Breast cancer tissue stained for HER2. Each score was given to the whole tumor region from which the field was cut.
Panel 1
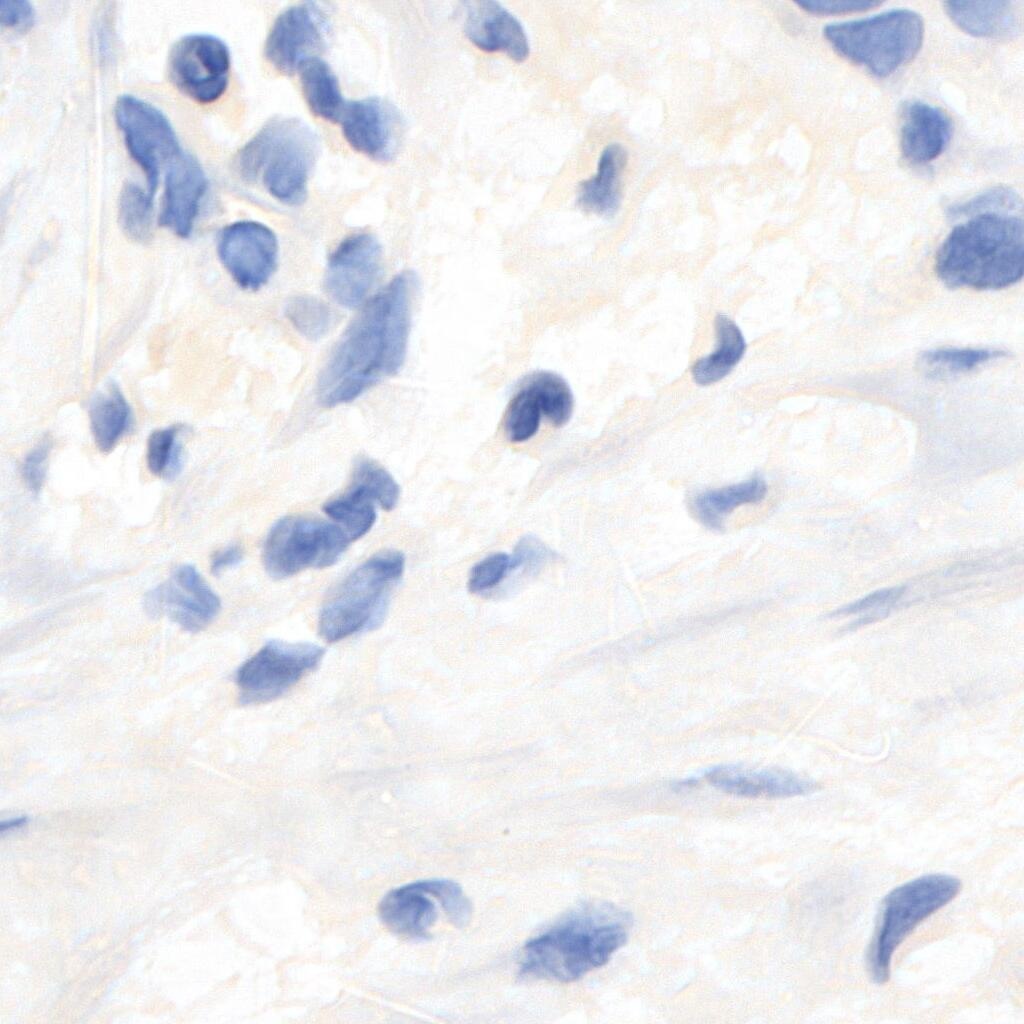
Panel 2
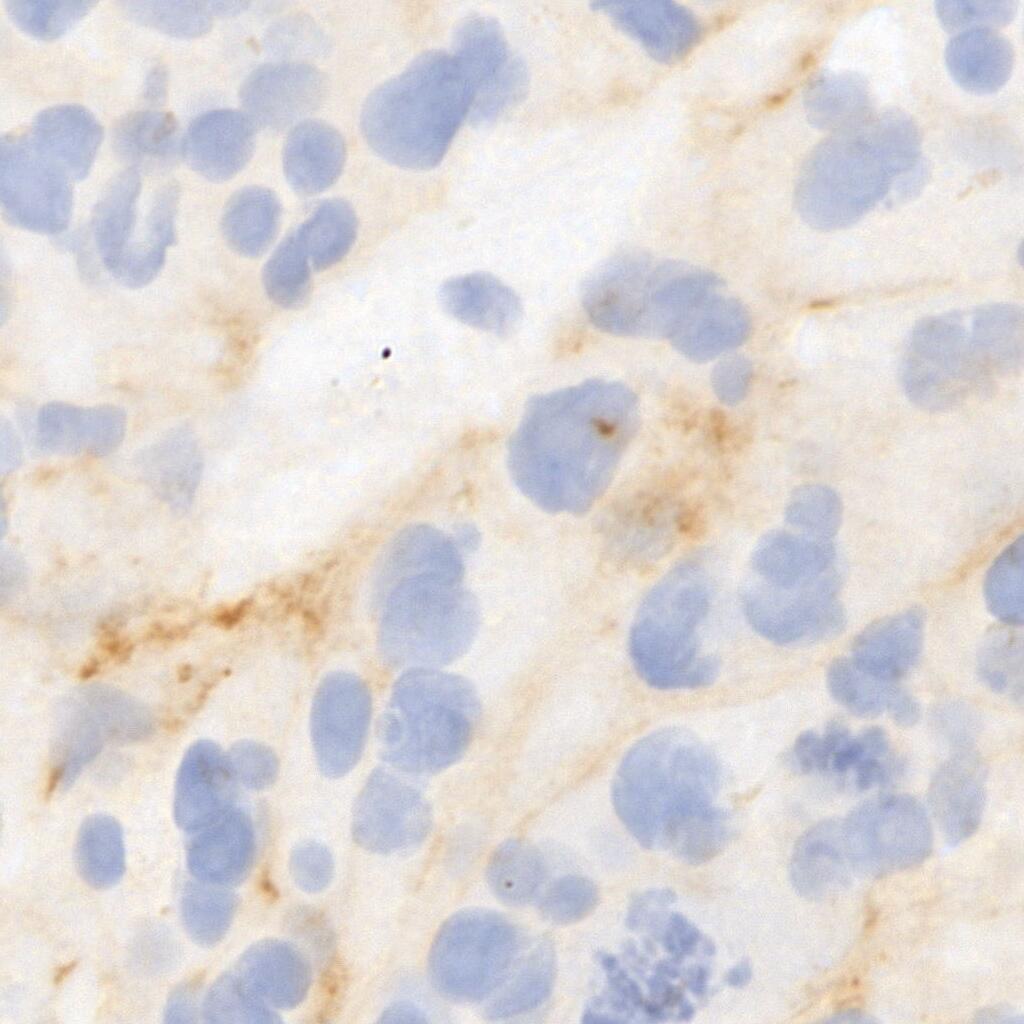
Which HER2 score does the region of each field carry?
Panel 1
The region scores 0, which is negative.
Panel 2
HER2 score of the region: 1+, negative. This score means faint or weak, incomplete membrane staining.